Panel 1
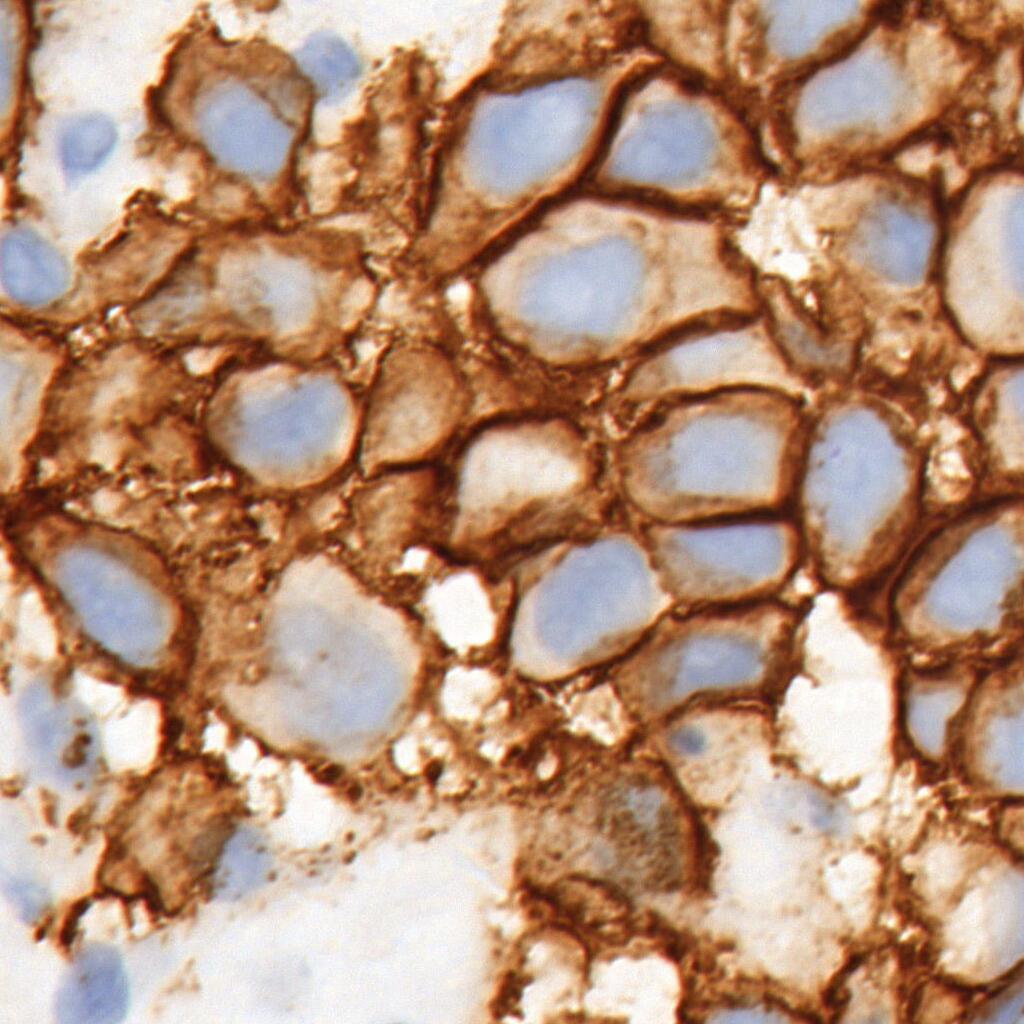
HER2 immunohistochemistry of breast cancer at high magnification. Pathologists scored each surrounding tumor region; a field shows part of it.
Region's HER2 IHC score: 3+
Interpretation: positive
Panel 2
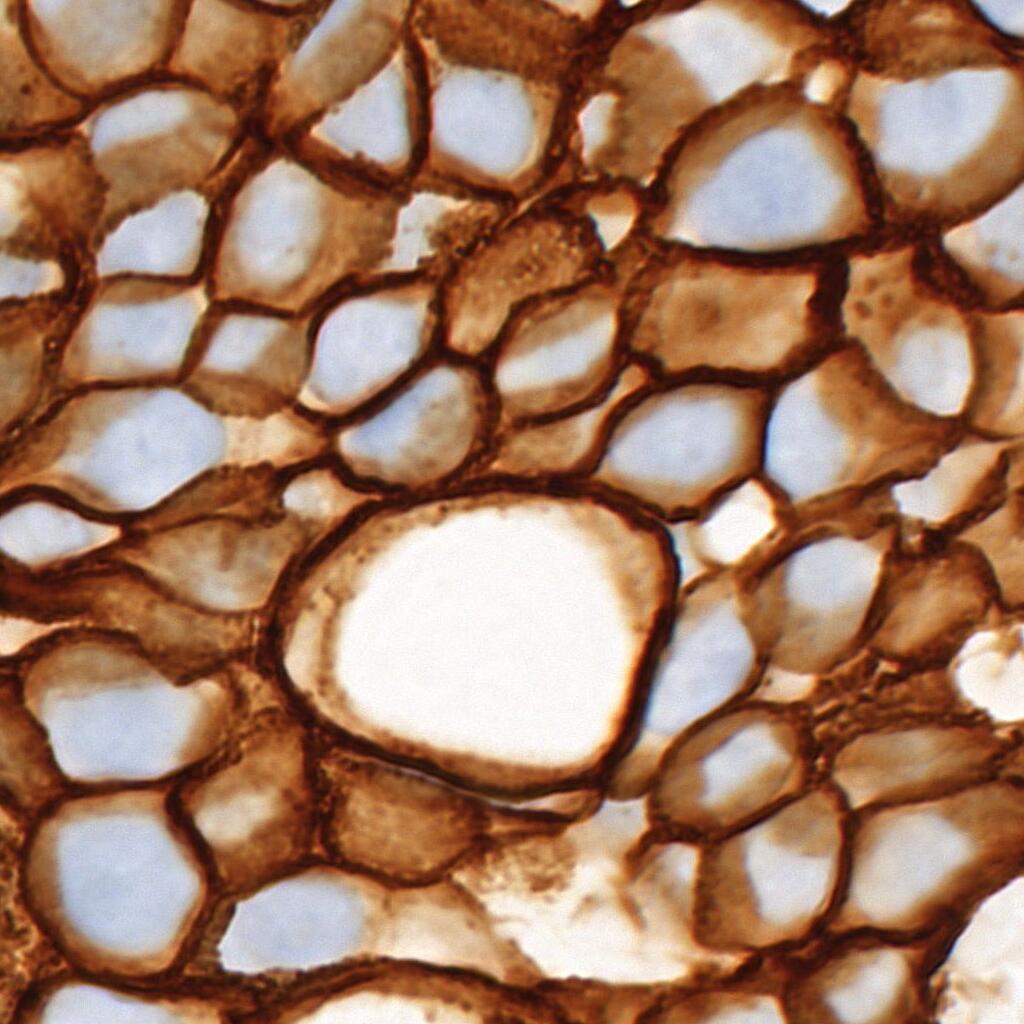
IHC score of the tumor region: 3+
Interpretation: positive